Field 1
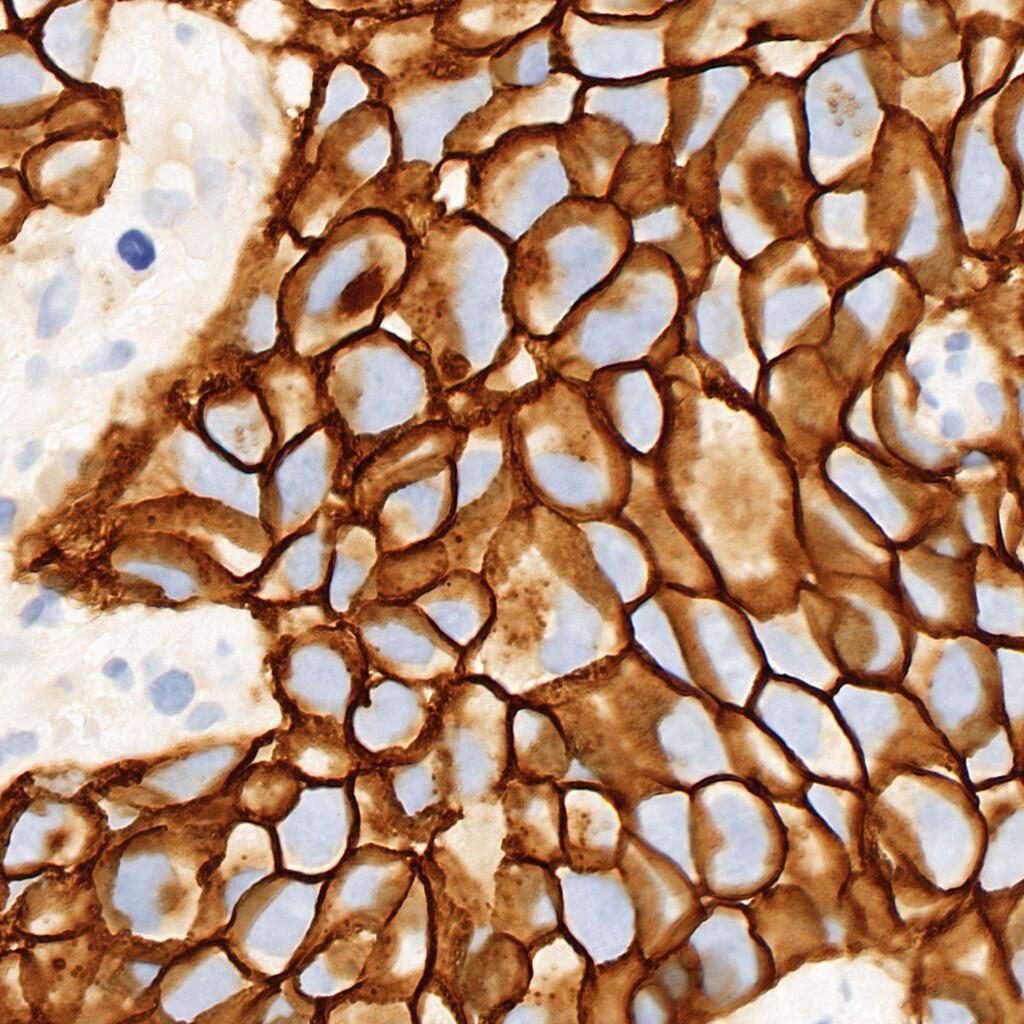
Breast cancer tissue stained for HER2.
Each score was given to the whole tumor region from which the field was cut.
IHC score of the tumor region: 3+
Interpretation: positive
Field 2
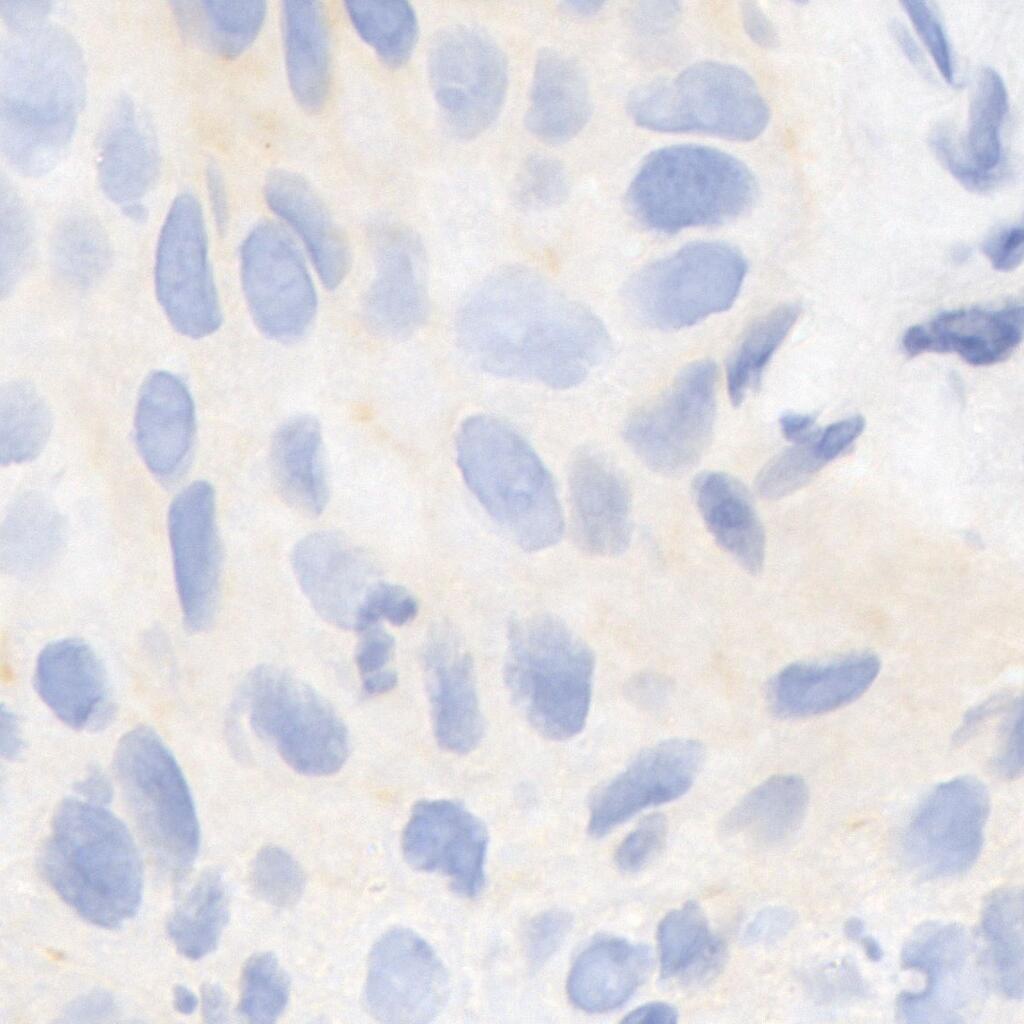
Region's HER2 IHC score: 0
Interpretation: negative